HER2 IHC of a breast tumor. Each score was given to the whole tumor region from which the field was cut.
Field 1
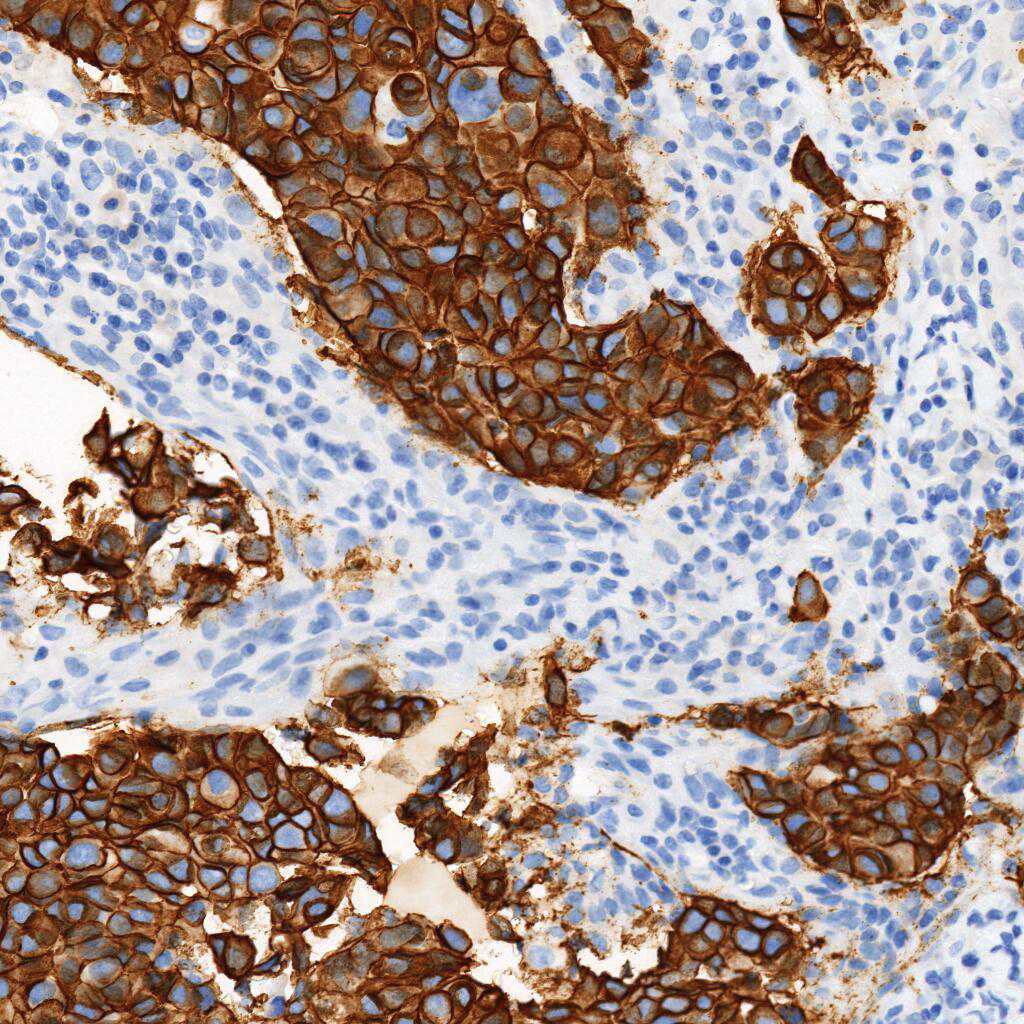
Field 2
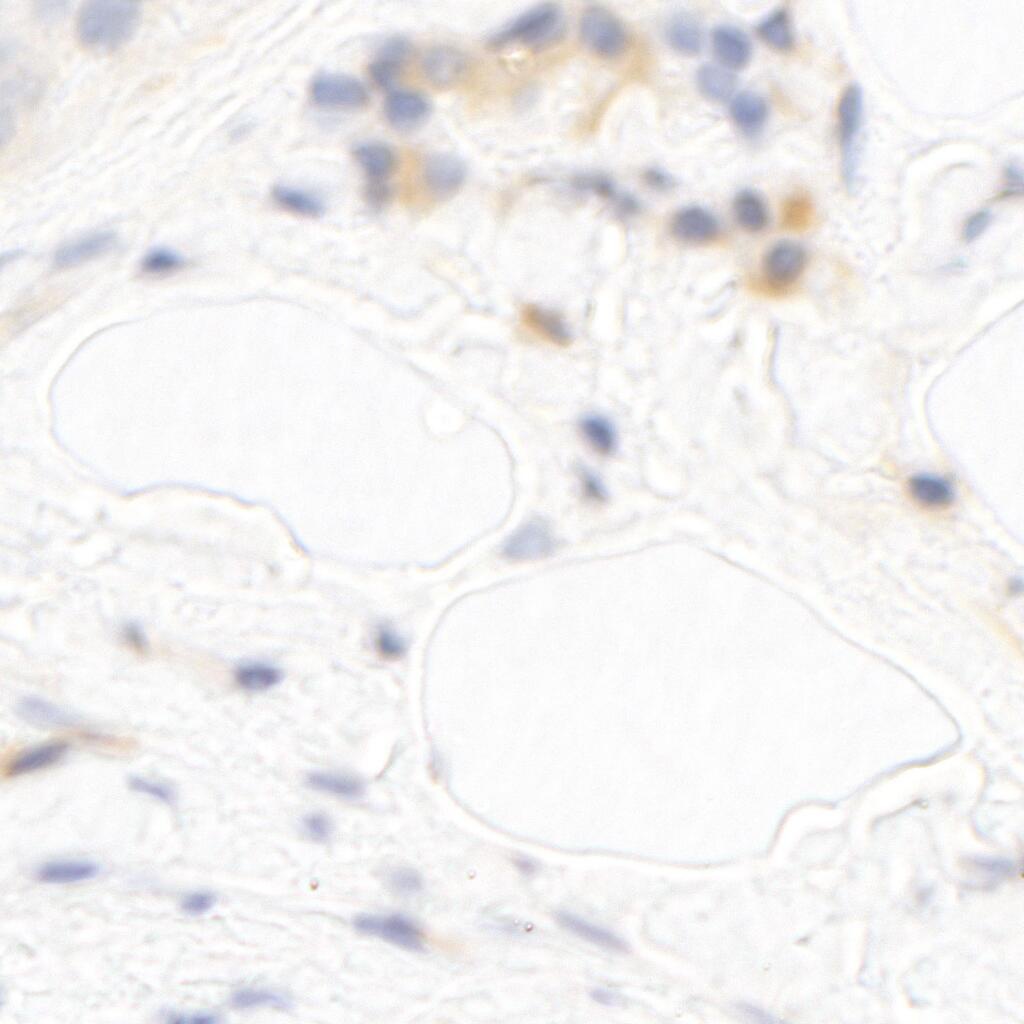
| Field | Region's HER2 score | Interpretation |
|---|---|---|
| 1 | 3+ | positive |
| 2 | 0 | negative |